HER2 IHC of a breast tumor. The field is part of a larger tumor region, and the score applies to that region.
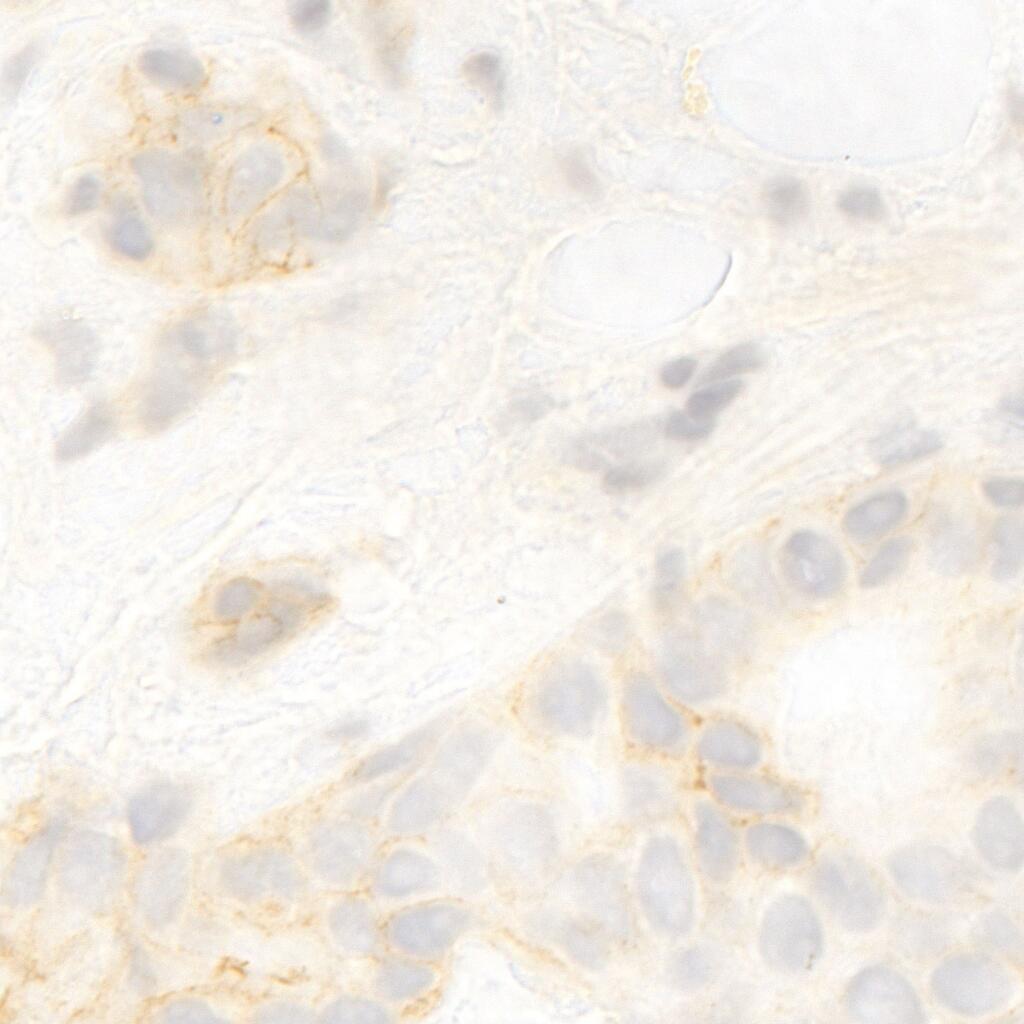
HER2 score of the region: 1+
Interpretation: negative